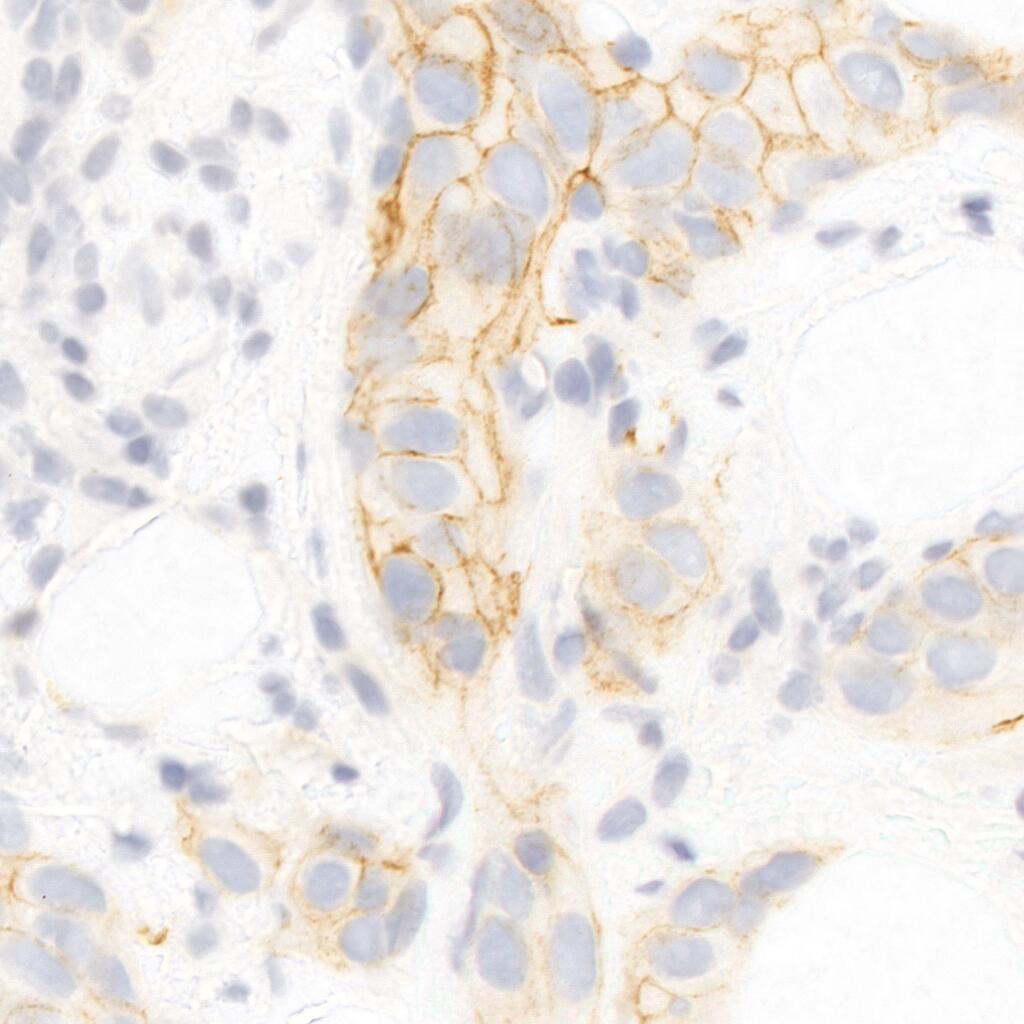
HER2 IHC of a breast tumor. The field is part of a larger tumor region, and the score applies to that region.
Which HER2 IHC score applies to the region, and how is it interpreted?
The region scores 1+, which is negative.